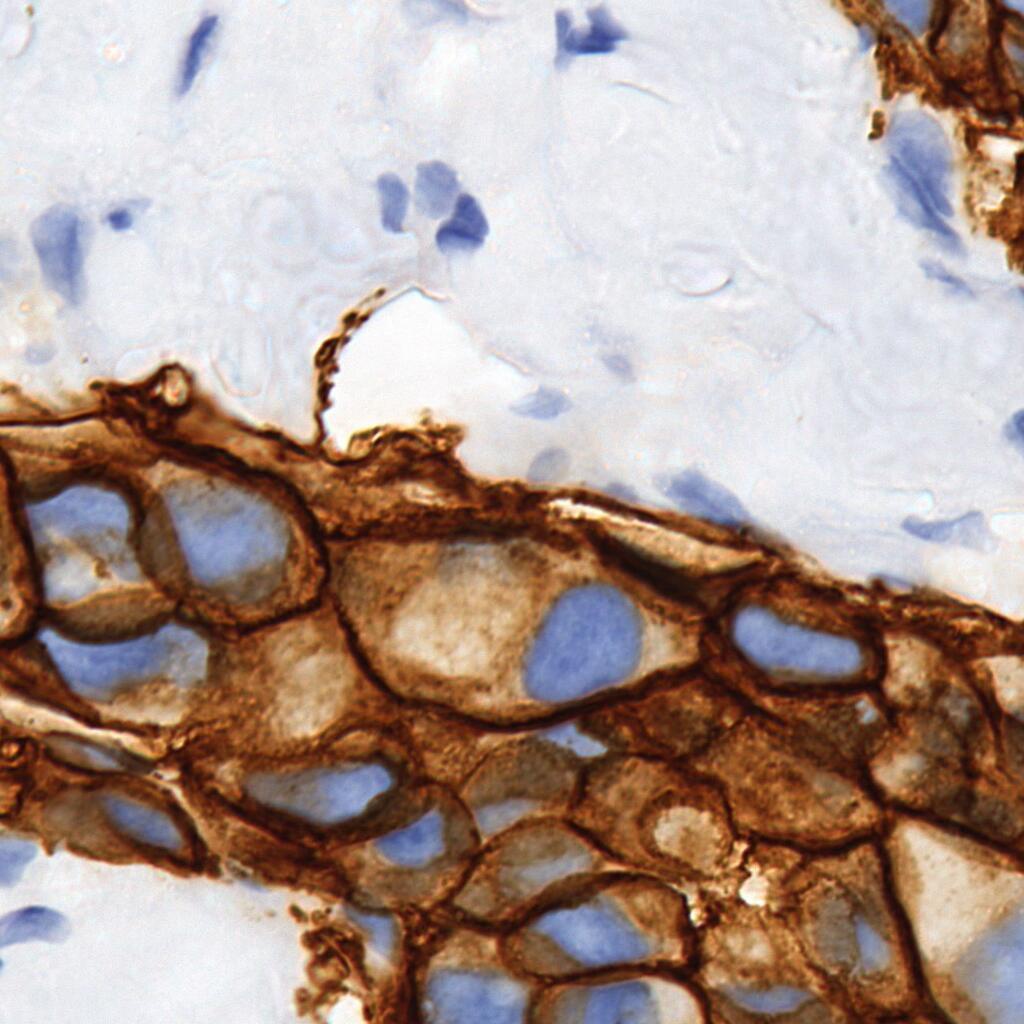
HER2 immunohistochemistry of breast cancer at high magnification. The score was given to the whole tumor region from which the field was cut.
HER2 score of the region: 3+ (positive).